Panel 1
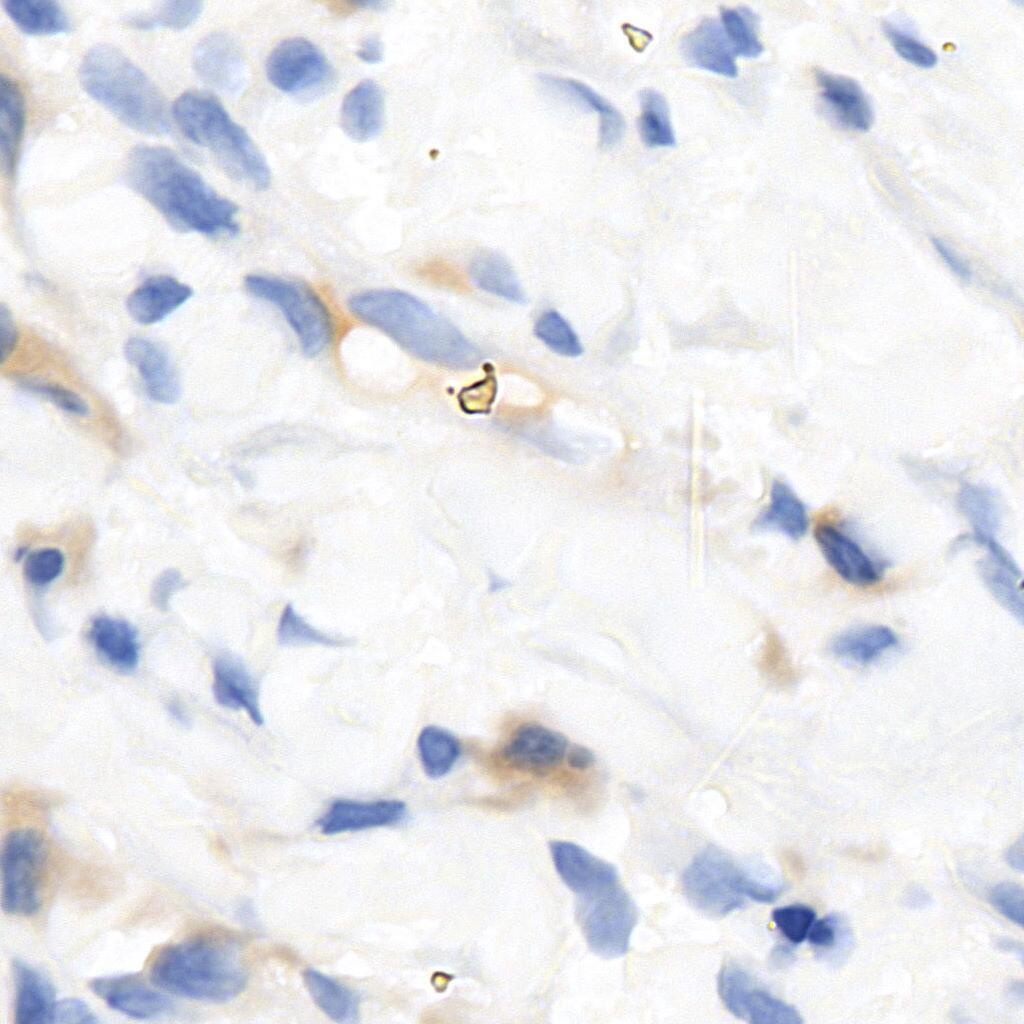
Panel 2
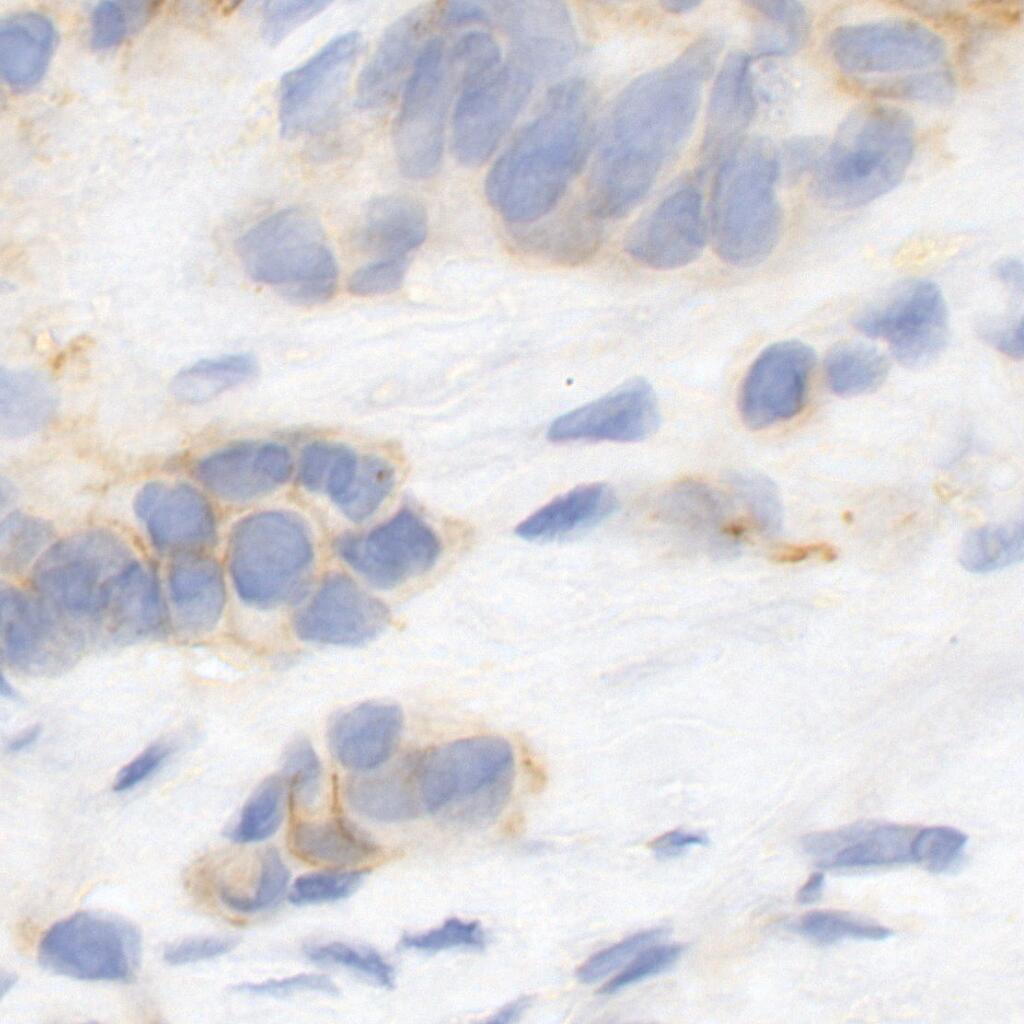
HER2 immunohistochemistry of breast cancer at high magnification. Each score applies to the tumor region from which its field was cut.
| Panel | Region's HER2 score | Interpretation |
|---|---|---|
| 1 | 0 | negative |
| 2 | 1+ | negative |